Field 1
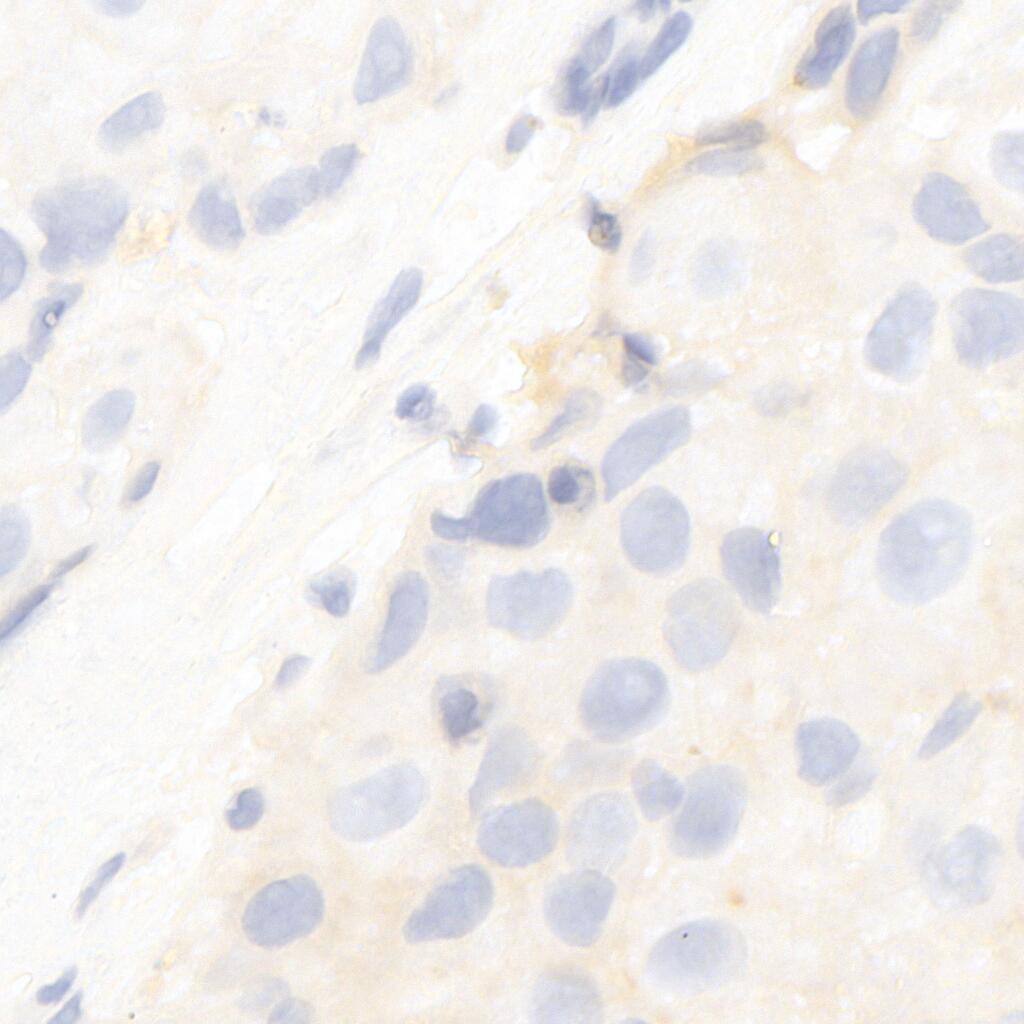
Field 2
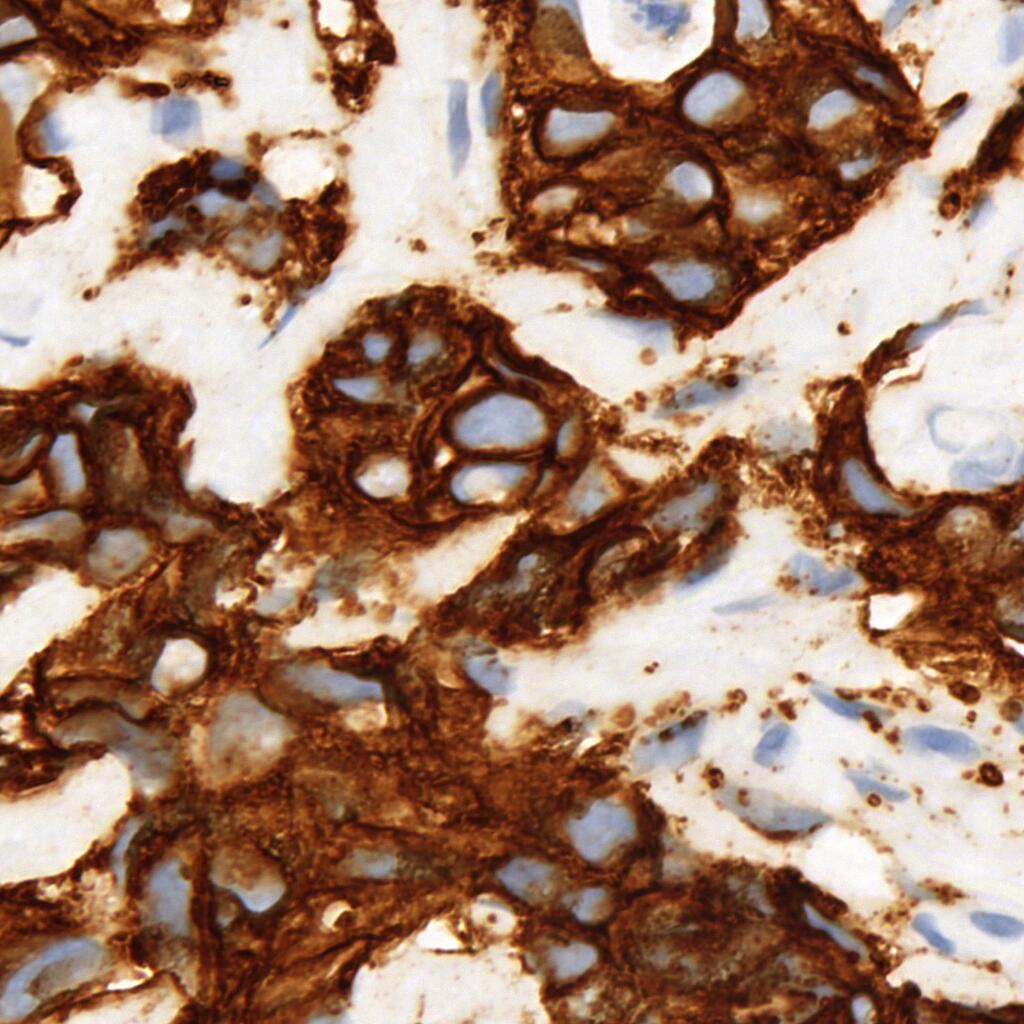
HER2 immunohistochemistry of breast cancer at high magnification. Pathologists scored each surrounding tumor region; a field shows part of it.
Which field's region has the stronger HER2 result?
The region of Field 2 (3+) scores higher than the region of Field 1 (0).
Field 1: negative.
Field 2: positive.